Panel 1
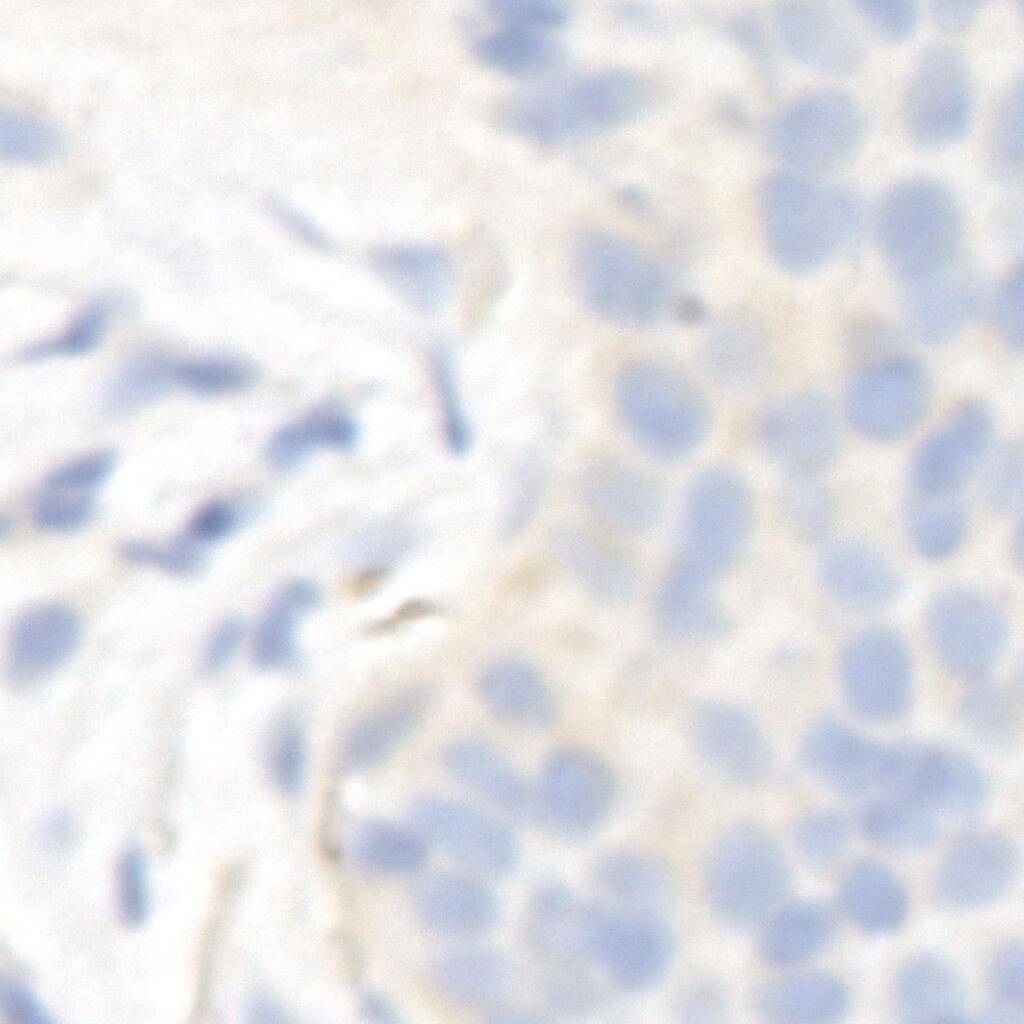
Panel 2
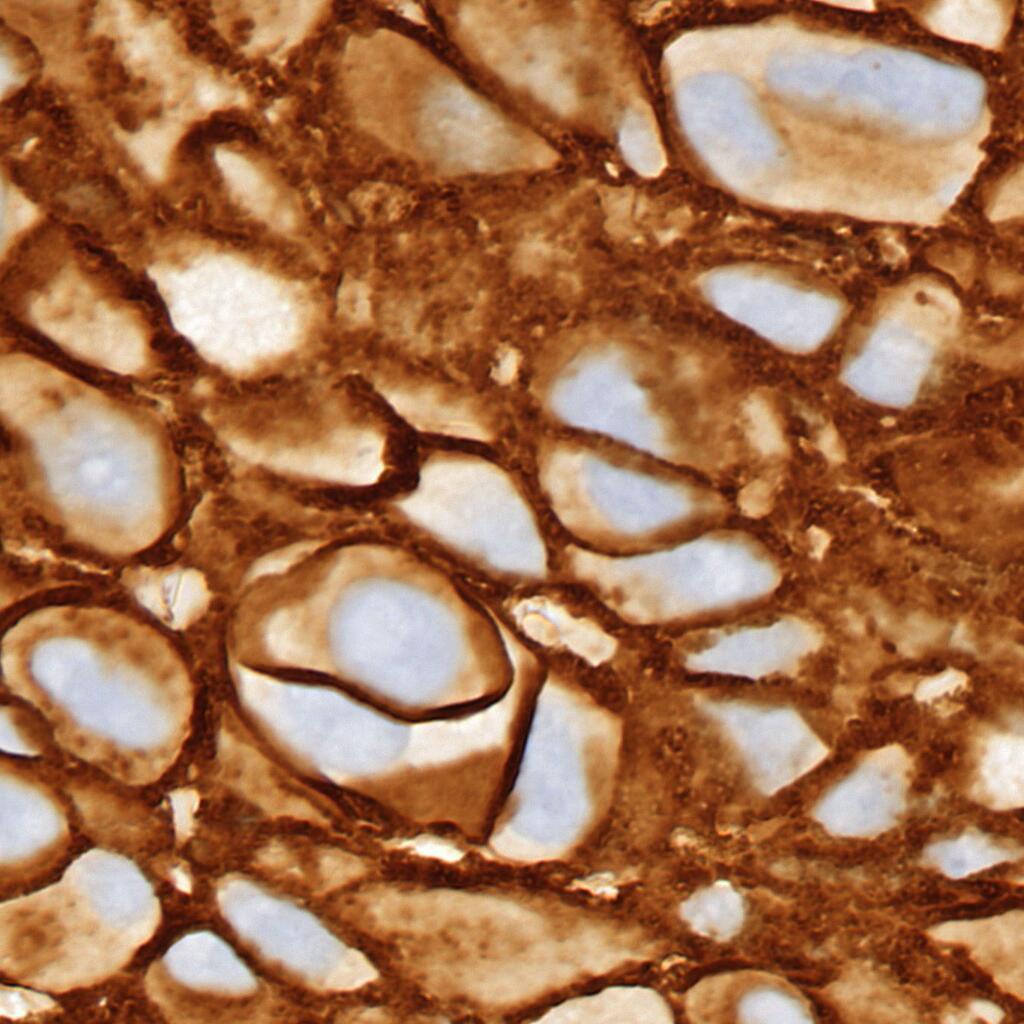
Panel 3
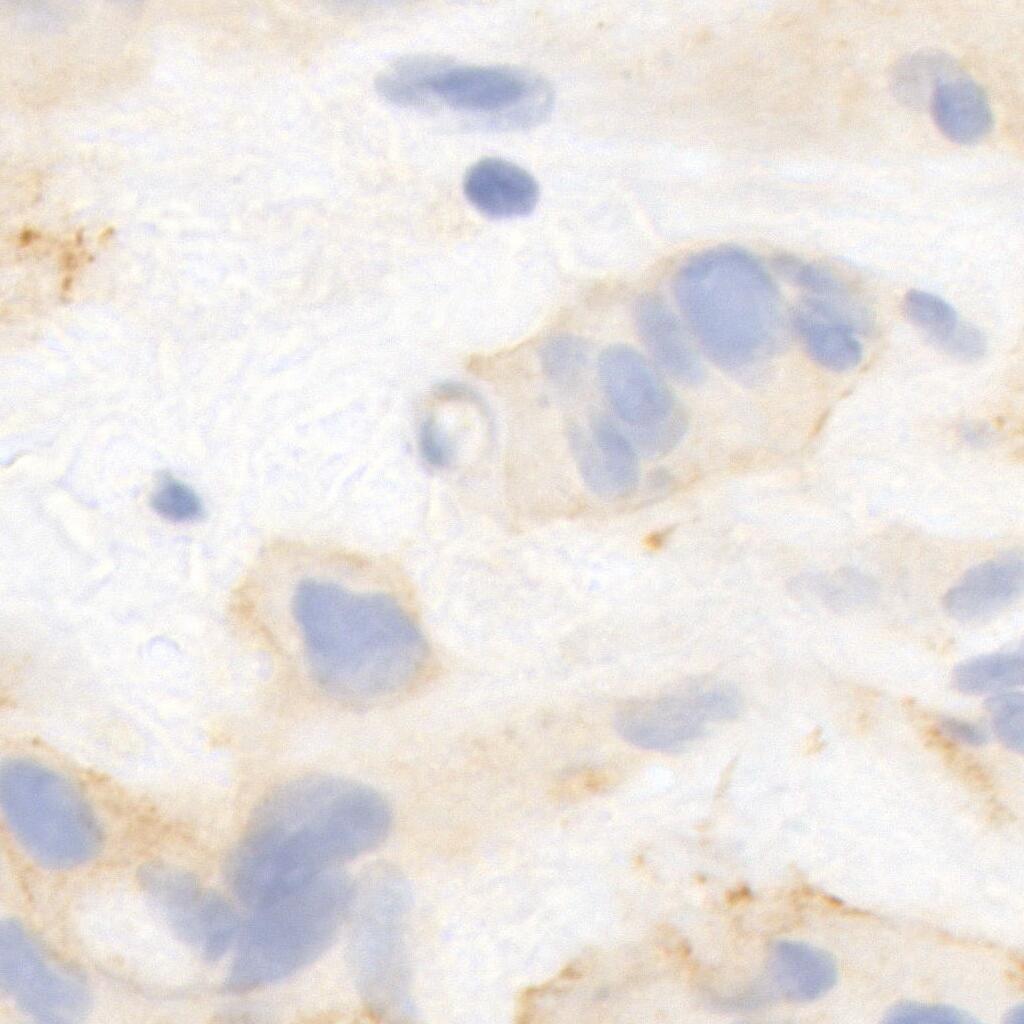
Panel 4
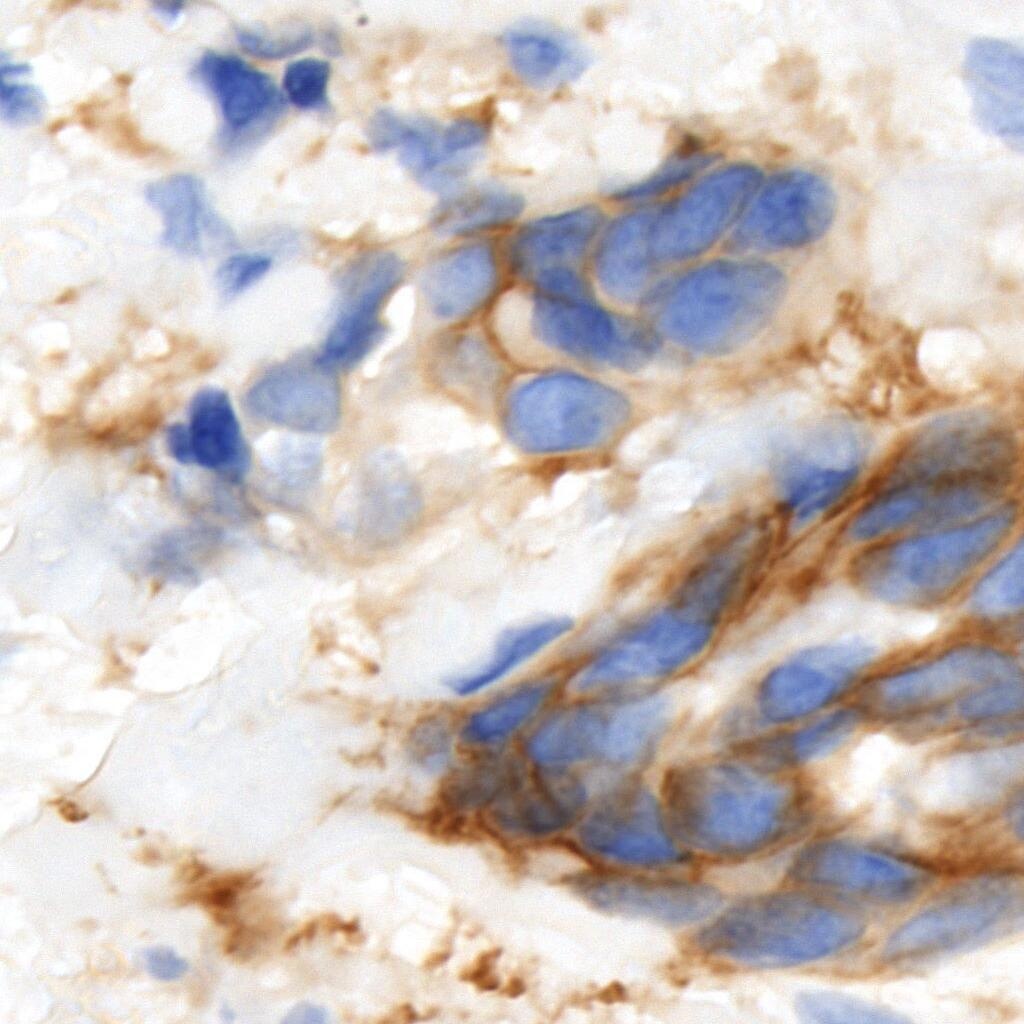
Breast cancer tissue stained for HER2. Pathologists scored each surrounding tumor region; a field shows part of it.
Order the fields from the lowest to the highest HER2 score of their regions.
Panel 1 (0), Panel 3 (1+), Panel 4 (2+), Panel 2 (3+).
Panel 1: negative.
Panel 2: positive.
Panel 3: negative.
Panel 4: equivocal.